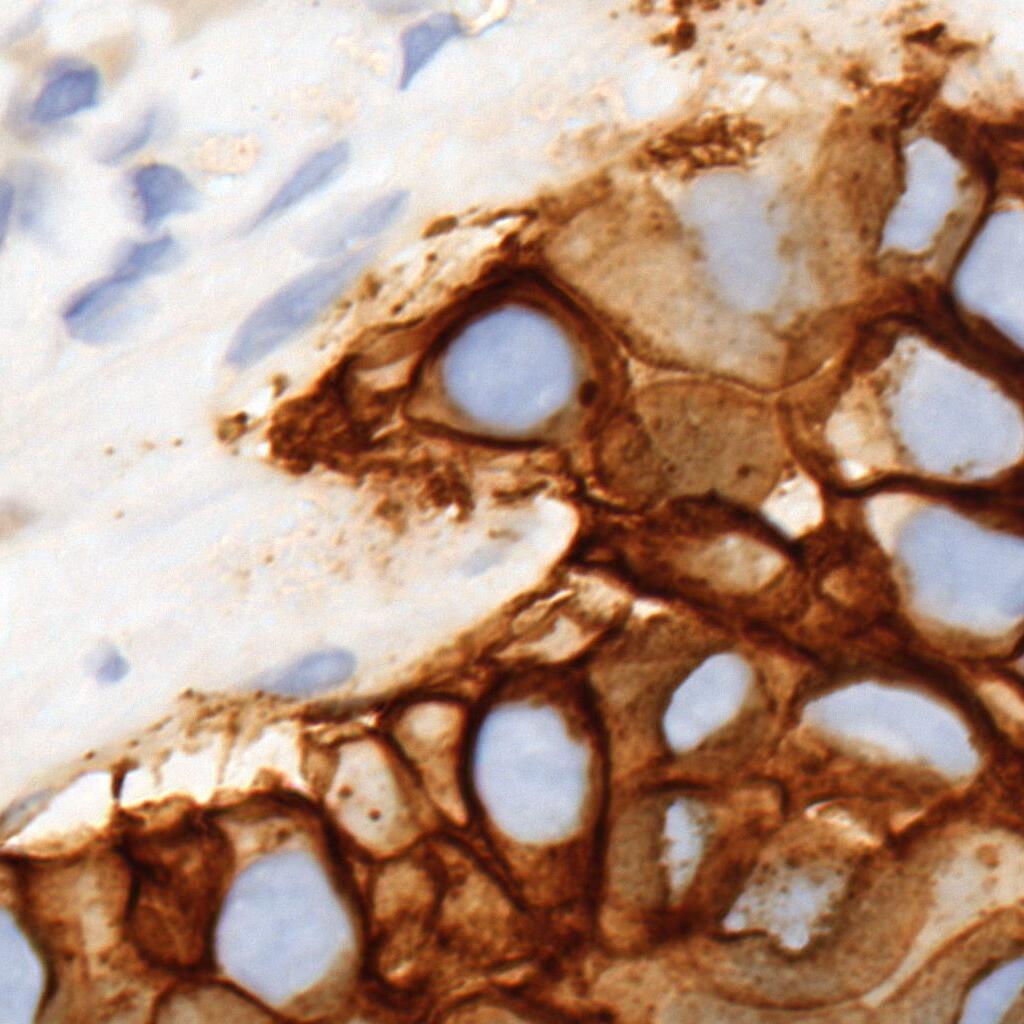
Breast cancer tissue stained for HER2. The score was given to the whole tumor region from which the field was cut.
HER2 score of the region: 3+
Interpretation: positive